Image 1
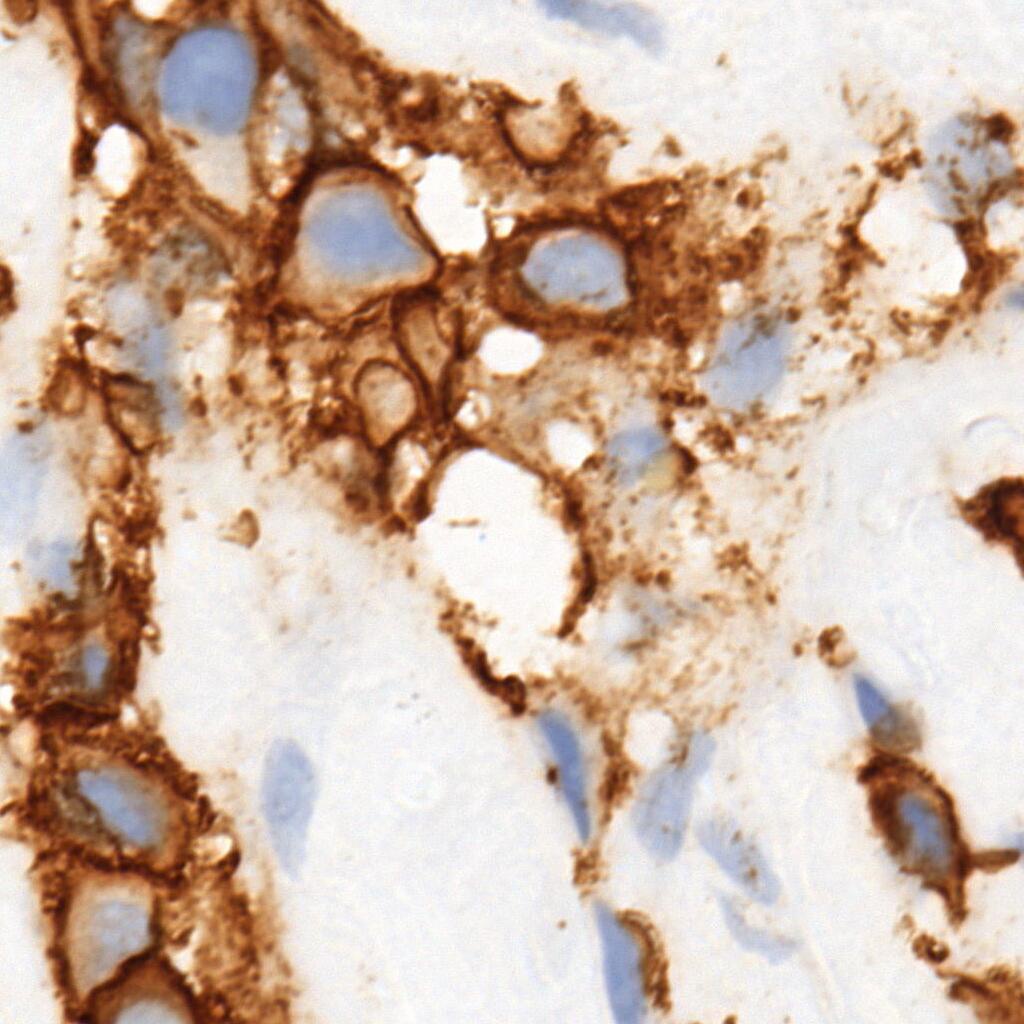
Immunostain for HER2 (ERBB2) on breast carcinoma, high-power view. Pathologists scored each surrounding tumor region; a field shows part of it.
IHC score of the tumor region: 3+
Interpretation: positive
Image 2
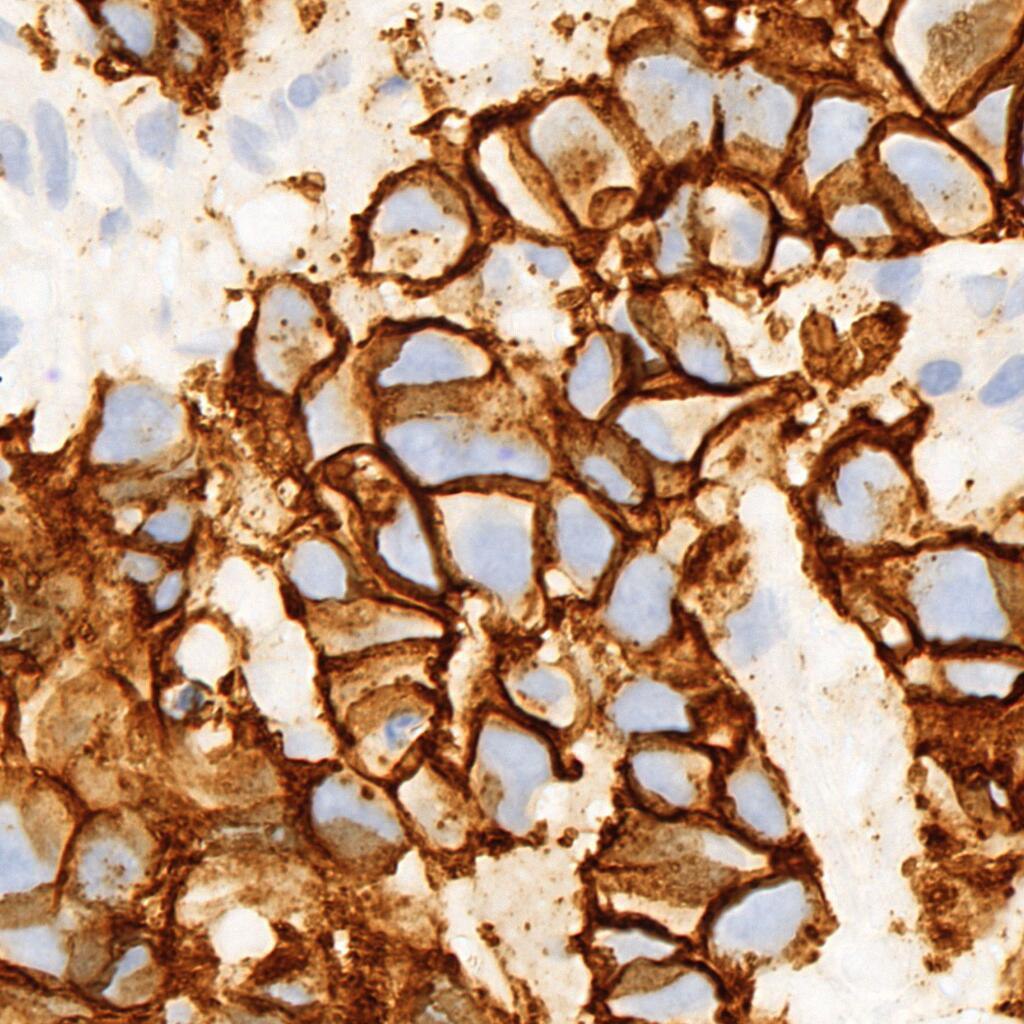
Region's HER2 IHC score: 3+
Interpretation: positive